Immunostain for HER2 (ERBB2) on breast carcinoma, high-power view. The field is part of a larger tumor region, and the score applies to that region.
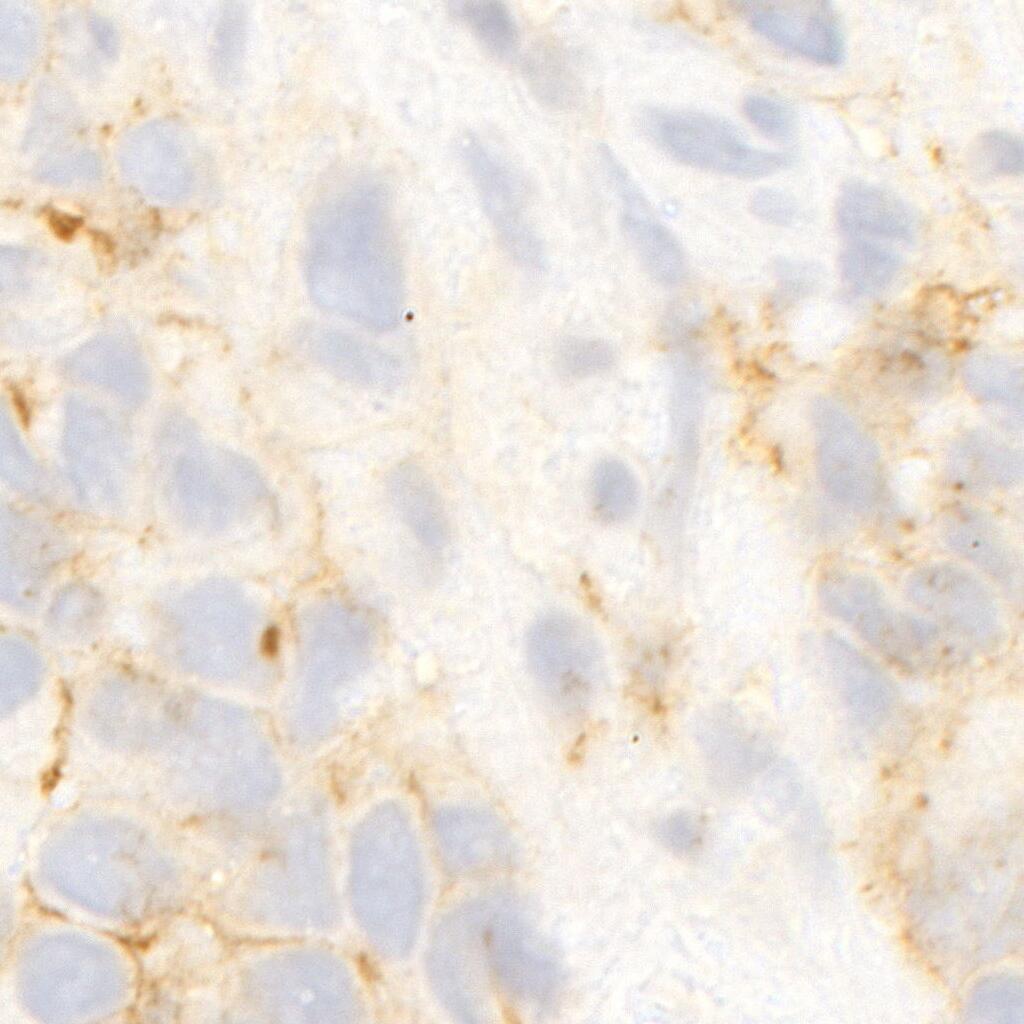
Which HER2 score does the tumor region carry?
The region scores 1+, a score defined as faint or weak, incomplete membrane staining. The result is negative.